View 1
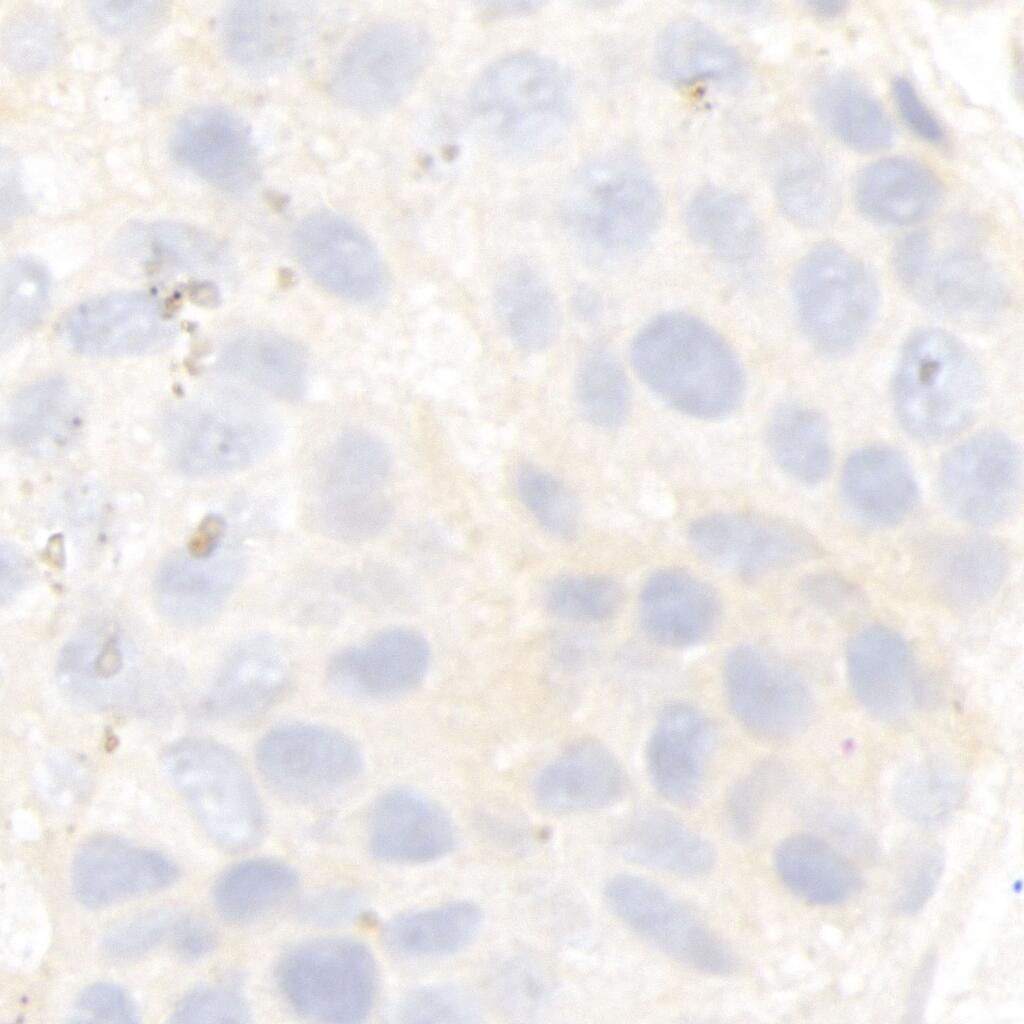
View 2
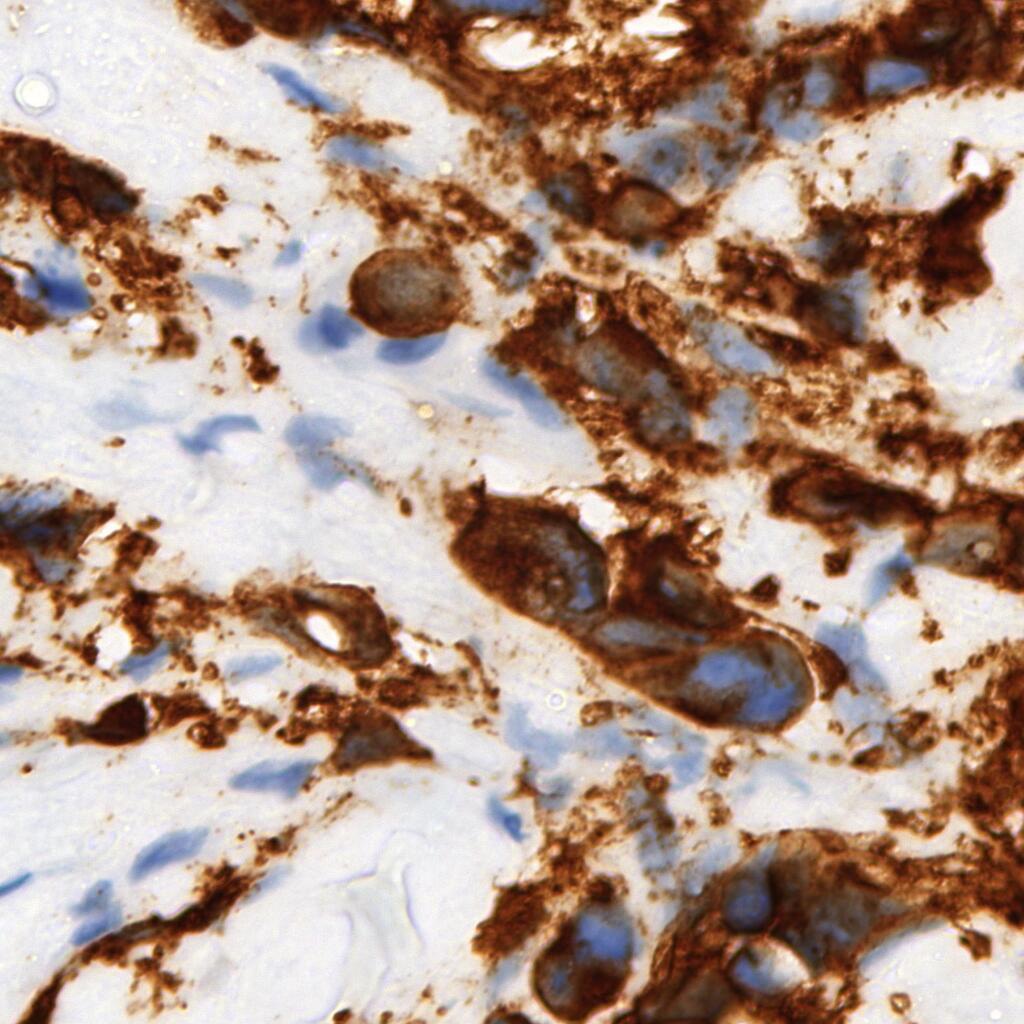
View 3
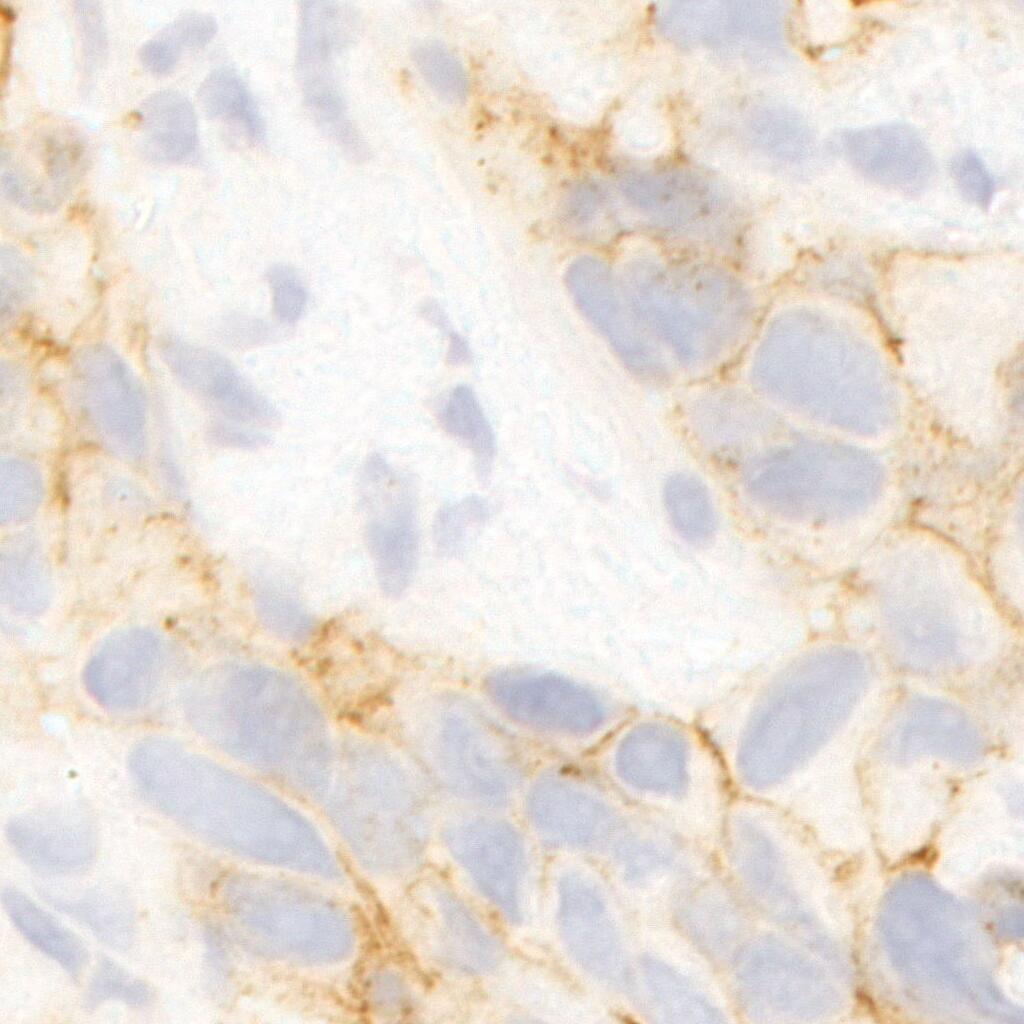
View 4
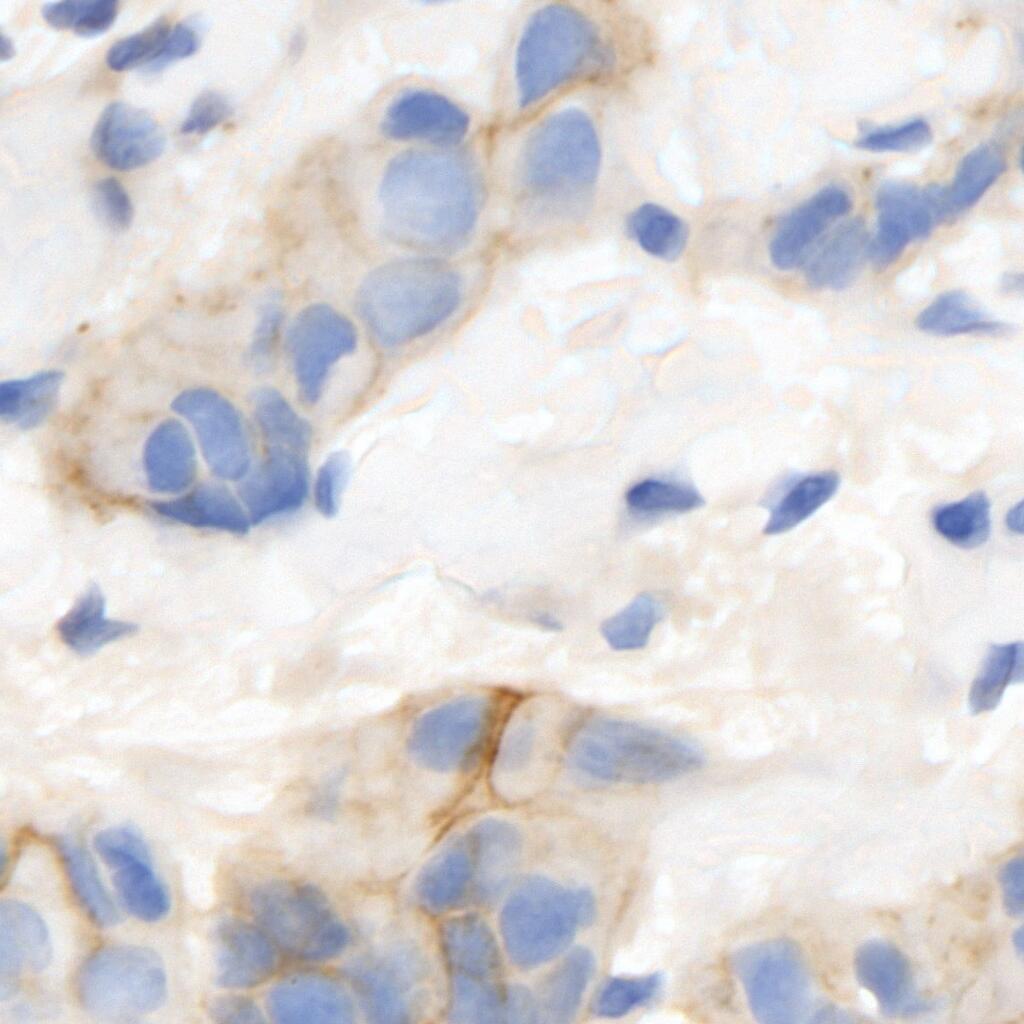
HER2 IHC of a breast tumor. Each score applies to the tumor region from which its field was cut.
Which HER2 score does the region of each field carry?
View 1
The region scores 0, which is negative.
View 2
The region is positive for HER2 by immunohistochemistry (score 3+).
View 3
The region is negative for HER2 by immunohistochemistry (score 1+).
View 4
HER2 score of the region: 1+, negative.